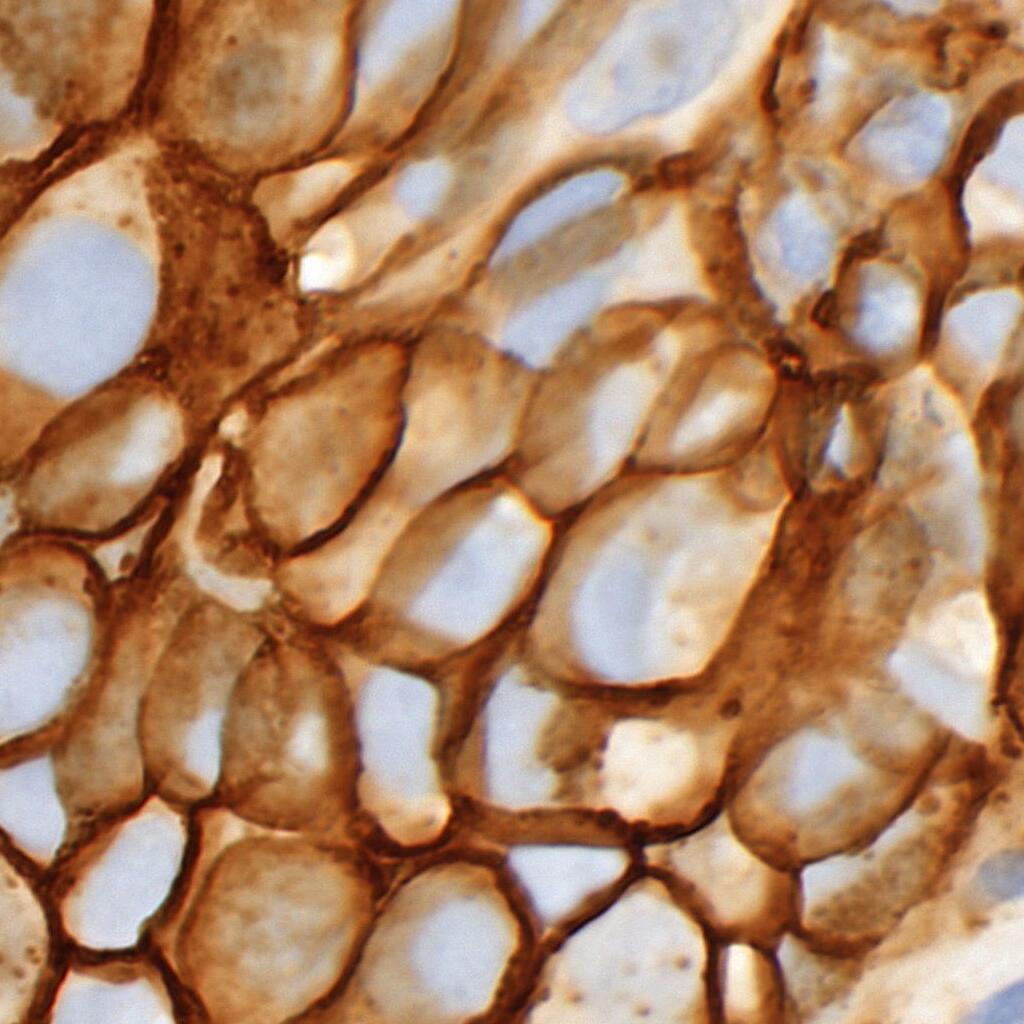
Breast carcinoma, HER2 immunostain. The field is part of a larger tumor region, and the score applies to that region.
Region's HER2 IHC score: 3+
Interpretation: positive